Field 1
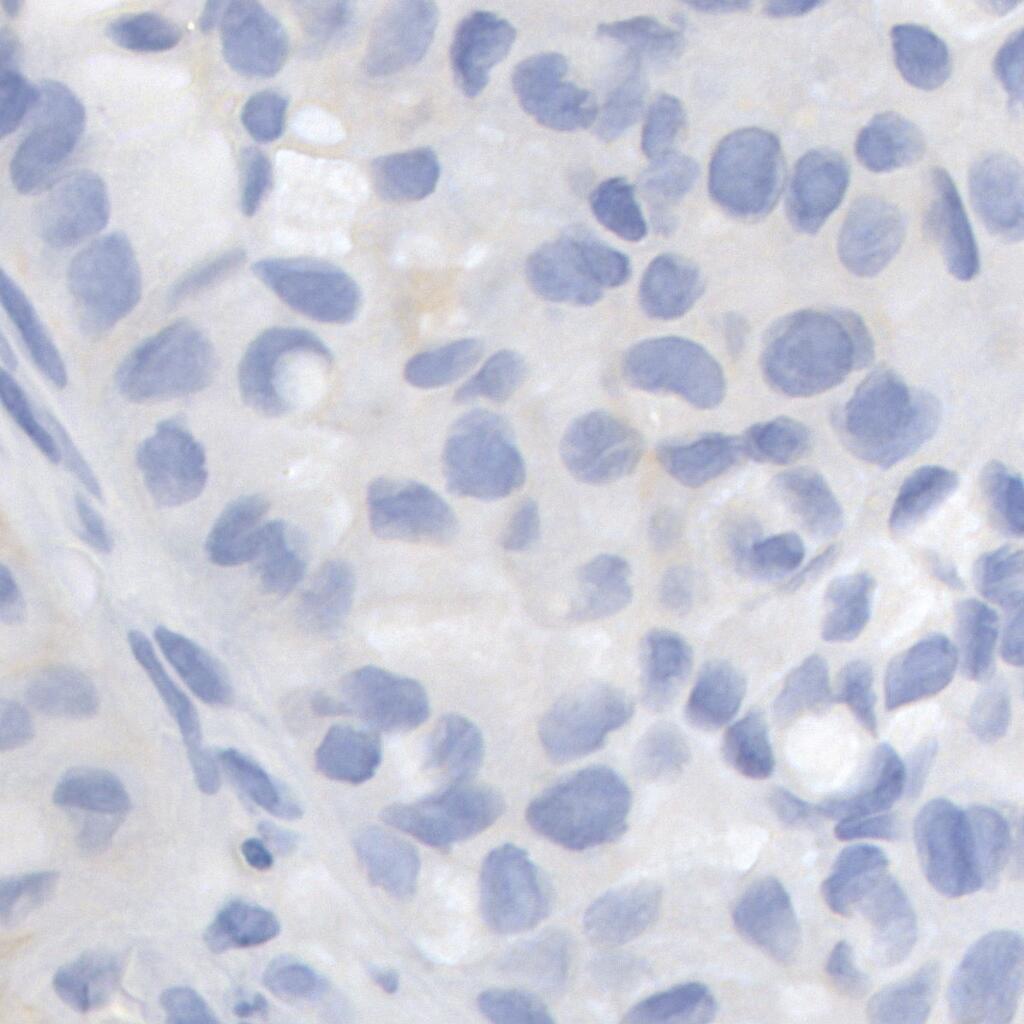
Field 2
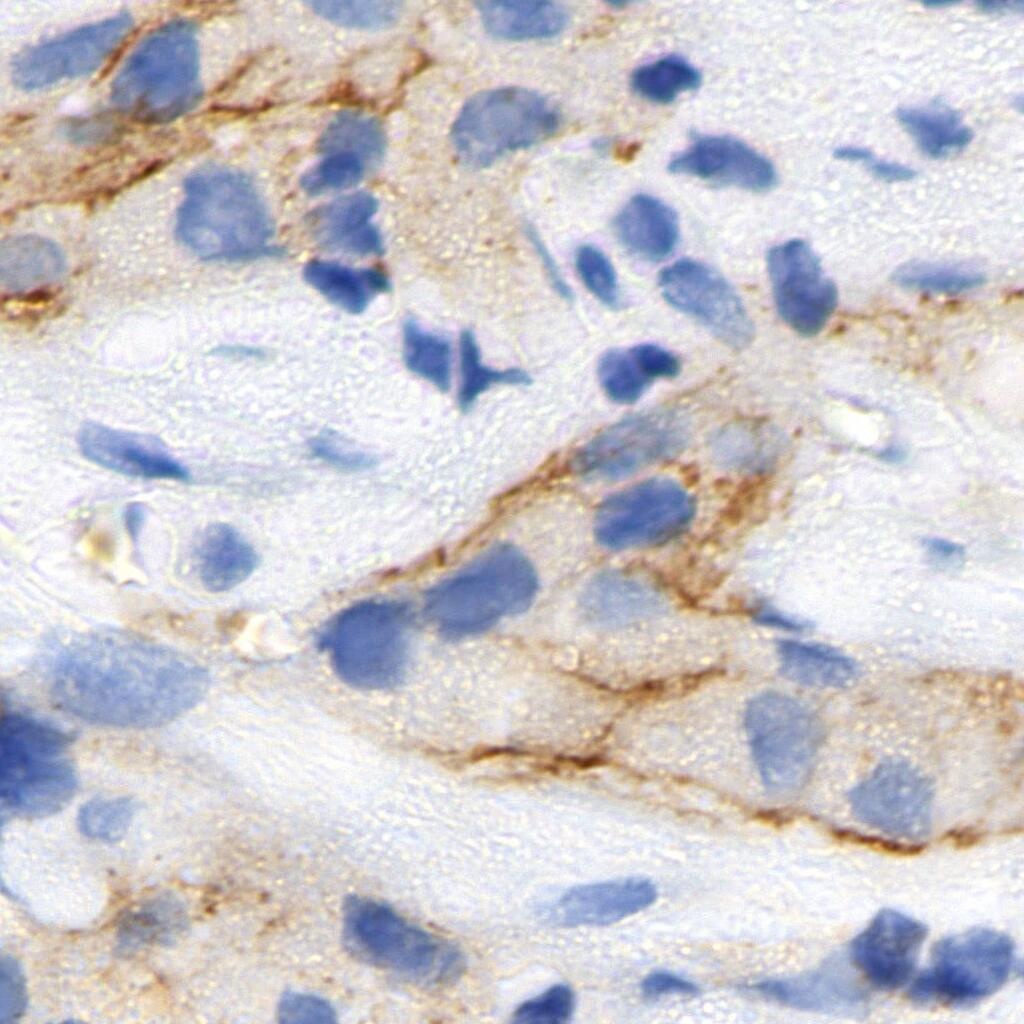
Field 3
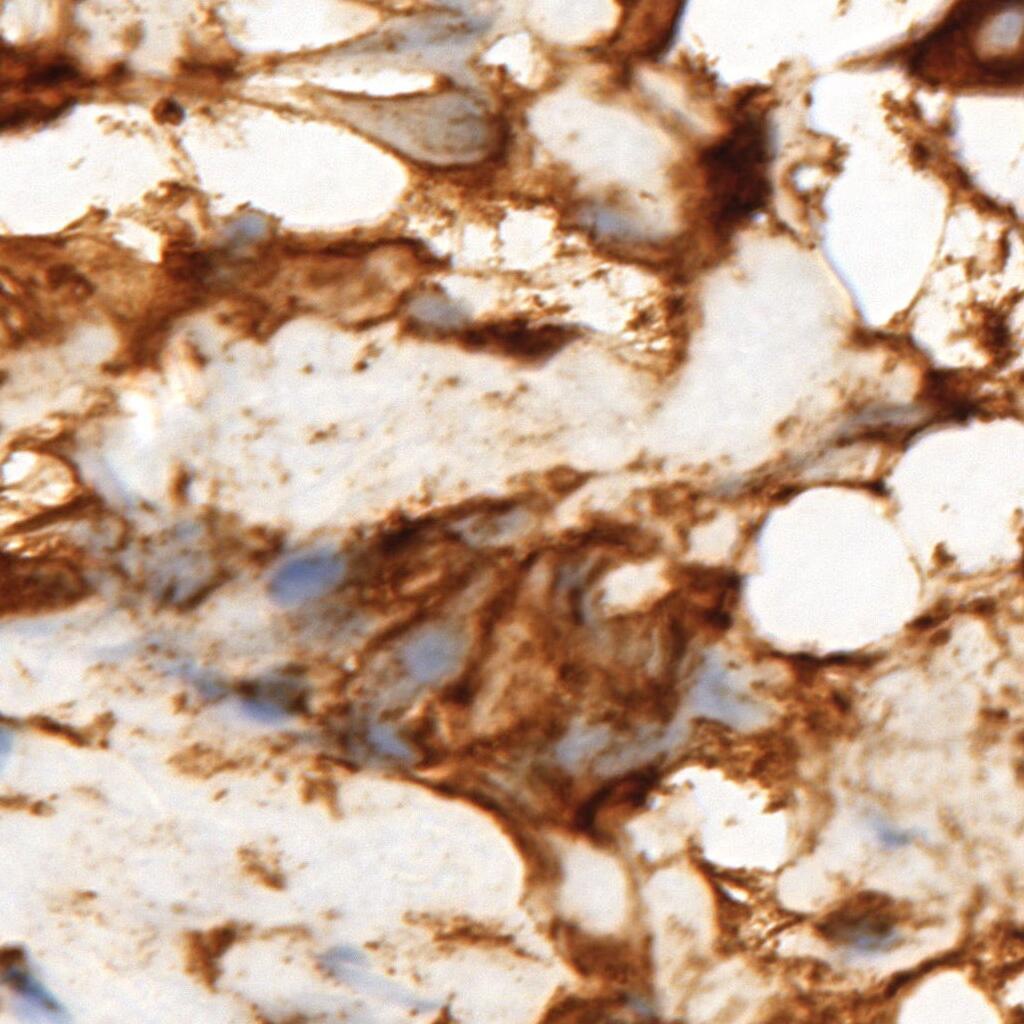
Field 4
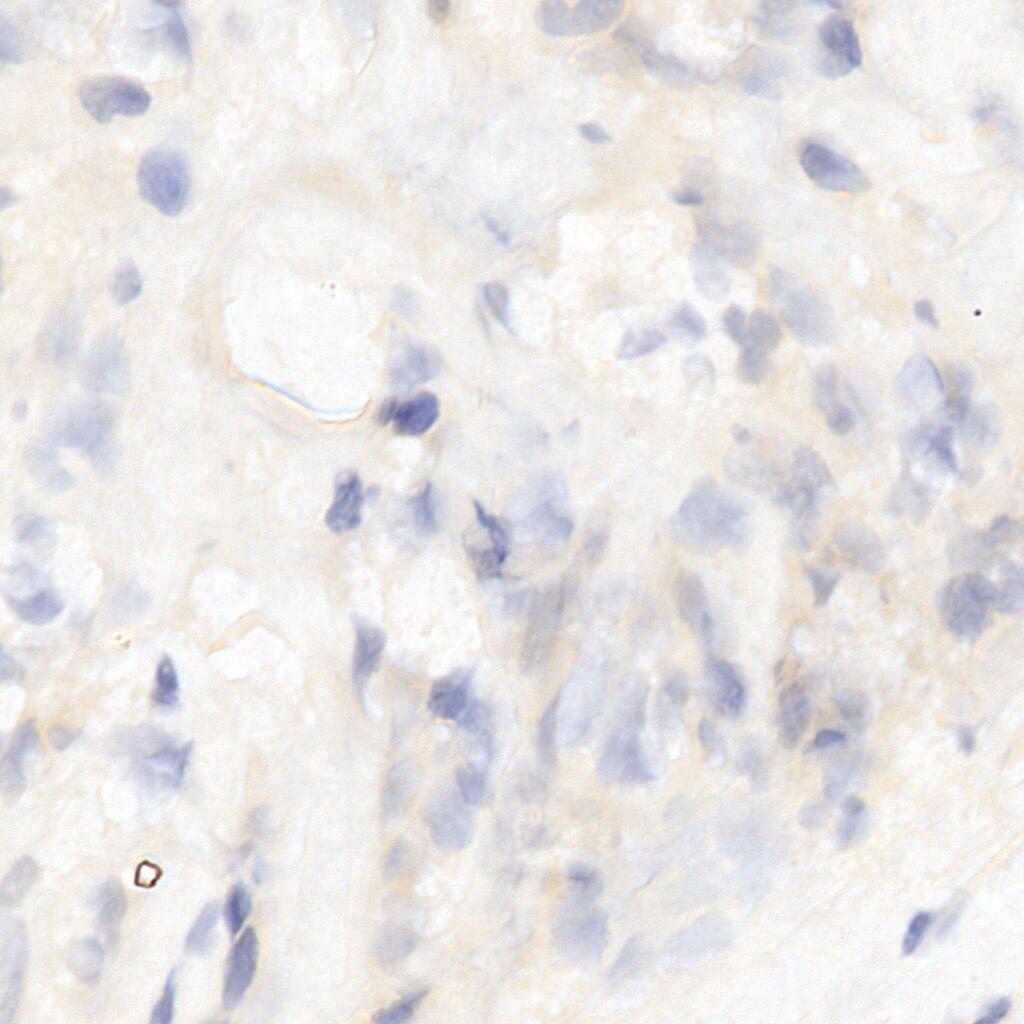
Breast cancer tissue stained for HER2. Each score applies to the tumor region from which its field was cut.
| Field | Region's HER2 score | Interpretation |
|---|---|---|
| 1 | 0 | negative |
| 2 | 2+ | equivocal |
| 3 | 3+ | positive |
| 4 | 0 | negative |